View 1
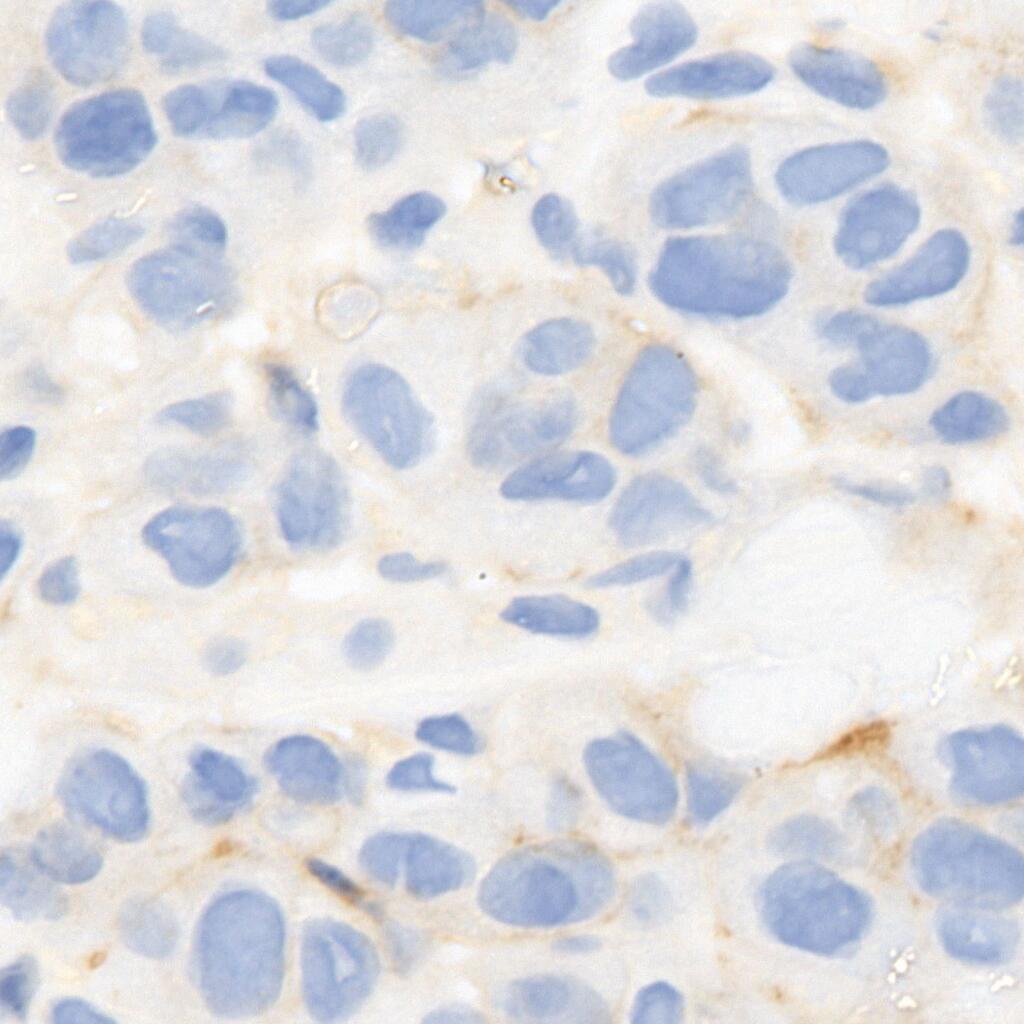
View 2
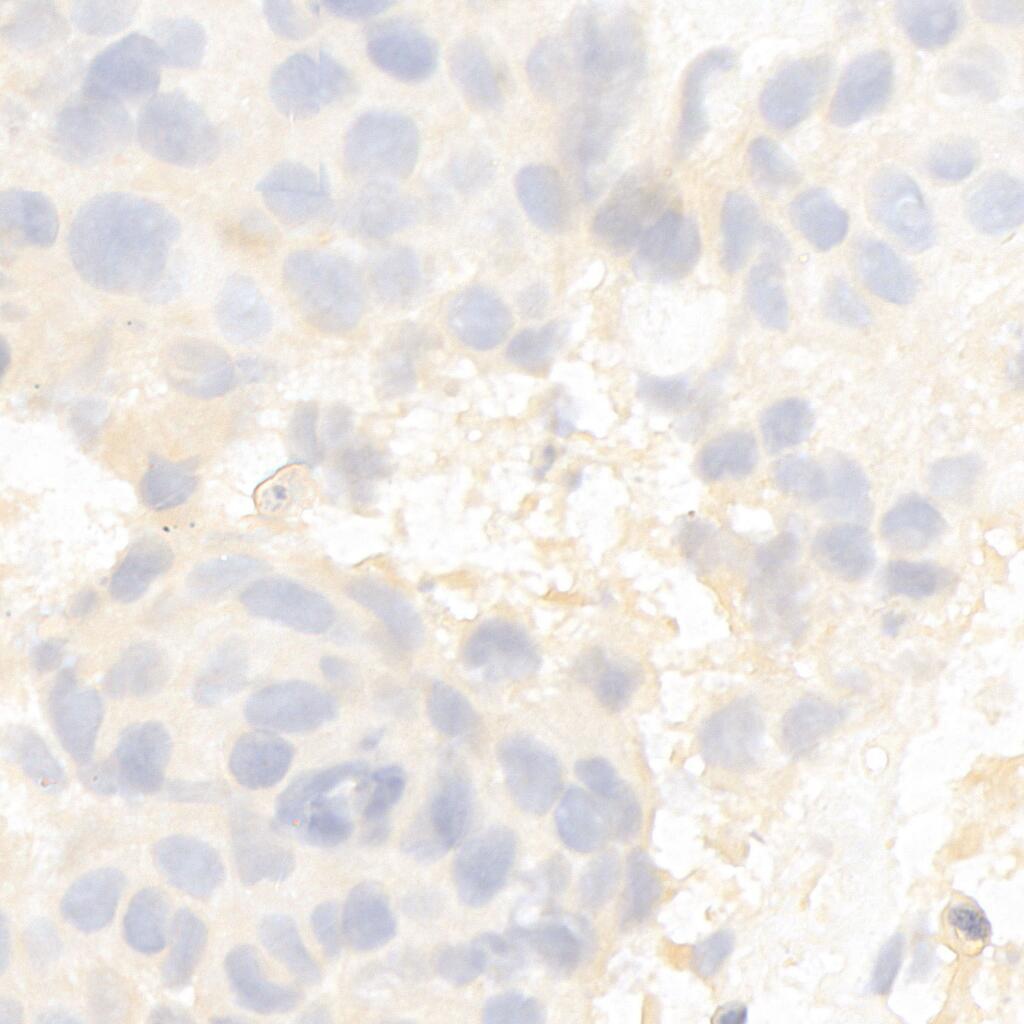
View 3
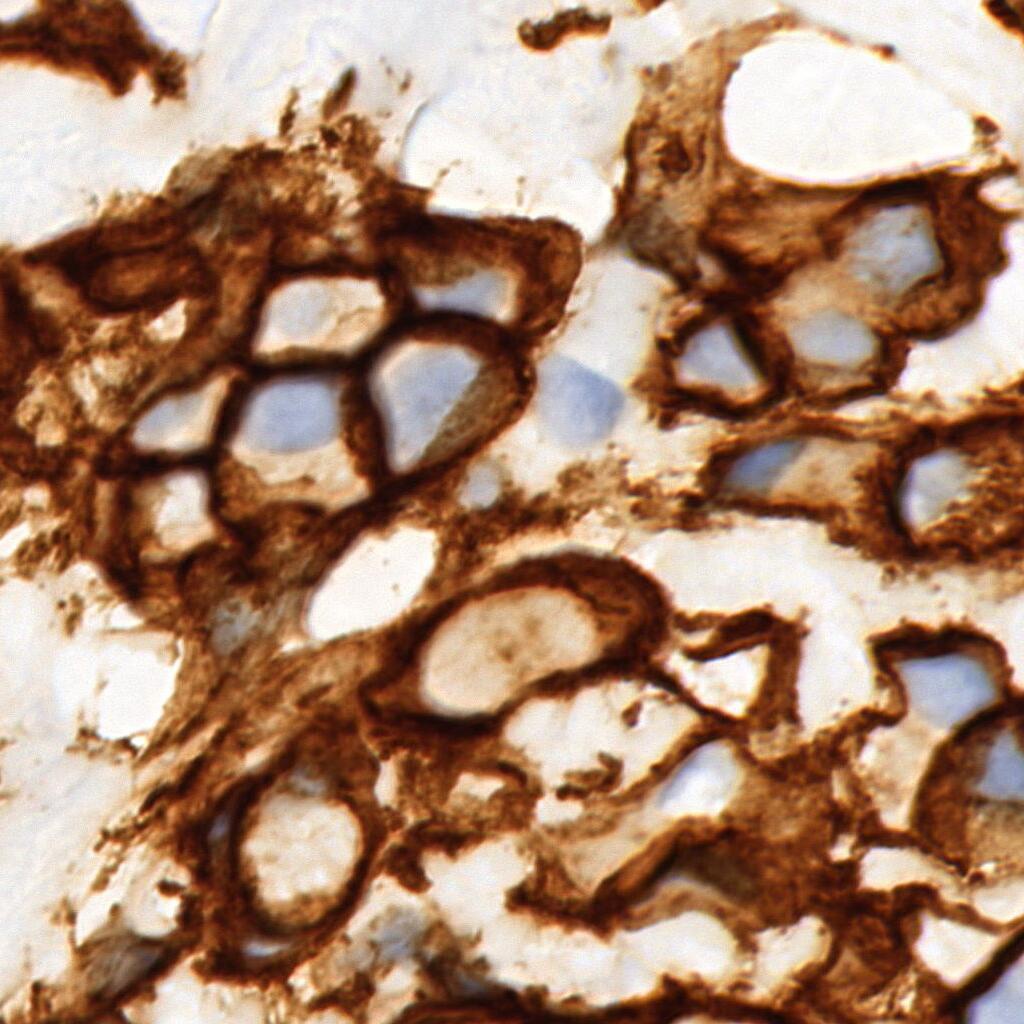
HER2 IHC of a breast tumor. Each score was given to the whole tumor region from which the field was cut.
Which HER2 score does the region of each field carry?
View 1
Region's HER2 IHC score: 1+, negative. This score means faint or weak, incomplete membrane staining.
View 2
Region's HER2 IHC score: 0, negative.
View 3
The region scores 3+, a score defined as strong, complete circumferential membrane staining in more than 10% of tumor cells. The result is positive.